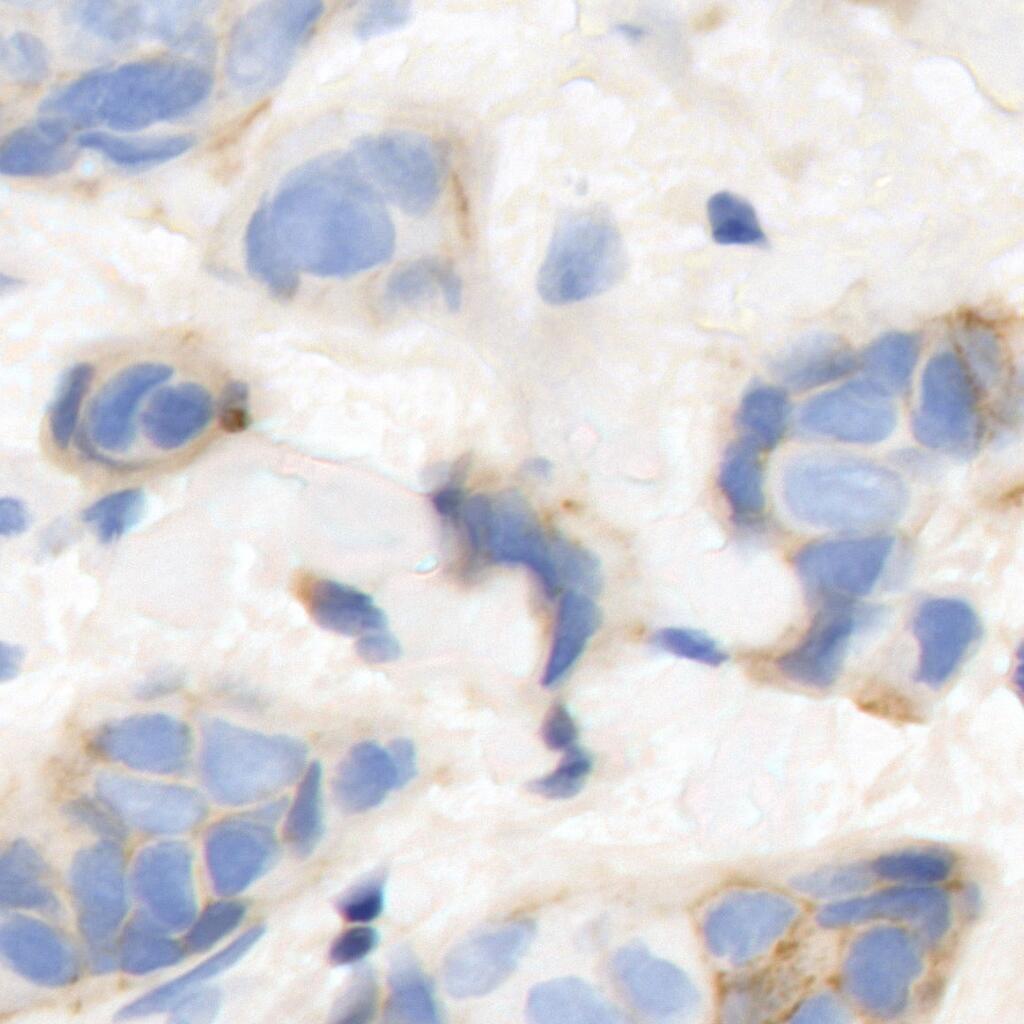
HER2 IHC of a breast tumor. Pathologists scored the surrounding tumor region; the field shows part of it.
The region is negative for HER2 by immunohistochemistry (score 1+).